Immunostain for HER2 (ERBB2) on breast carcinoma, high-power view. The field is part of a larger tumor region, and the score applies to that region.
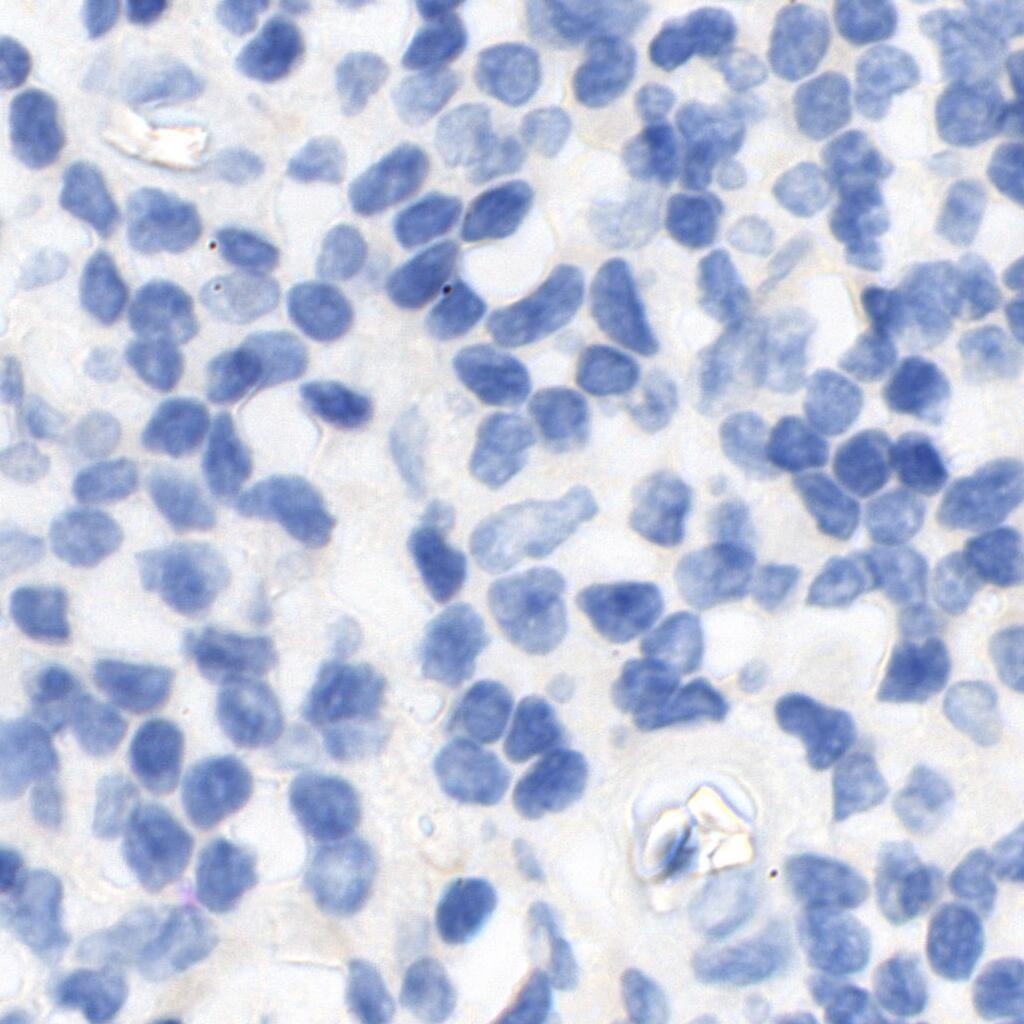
Region's HER2 IHC score: 0
Interpretation: negative